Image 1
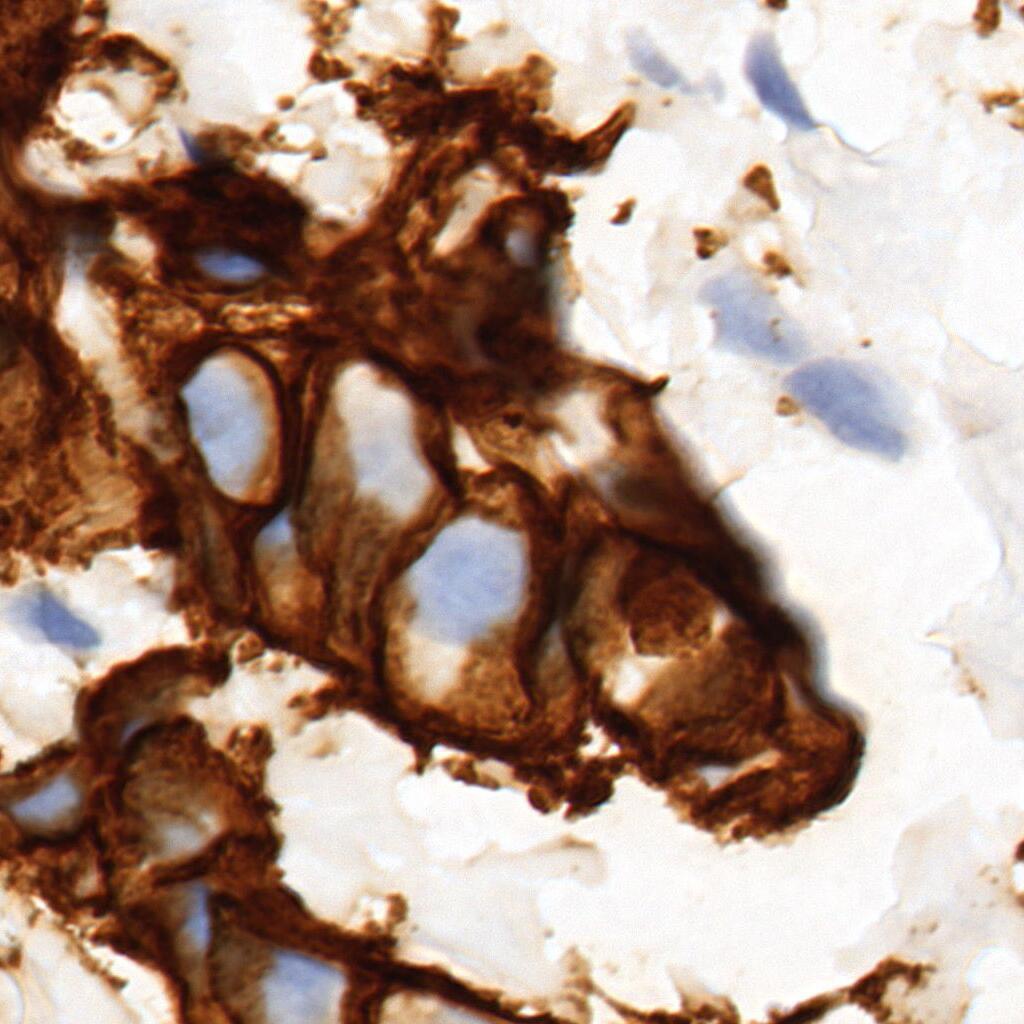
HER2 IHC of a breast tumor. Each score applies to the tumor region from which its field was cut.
{"region_her2_score": "3+", "interpretation": "positive"}
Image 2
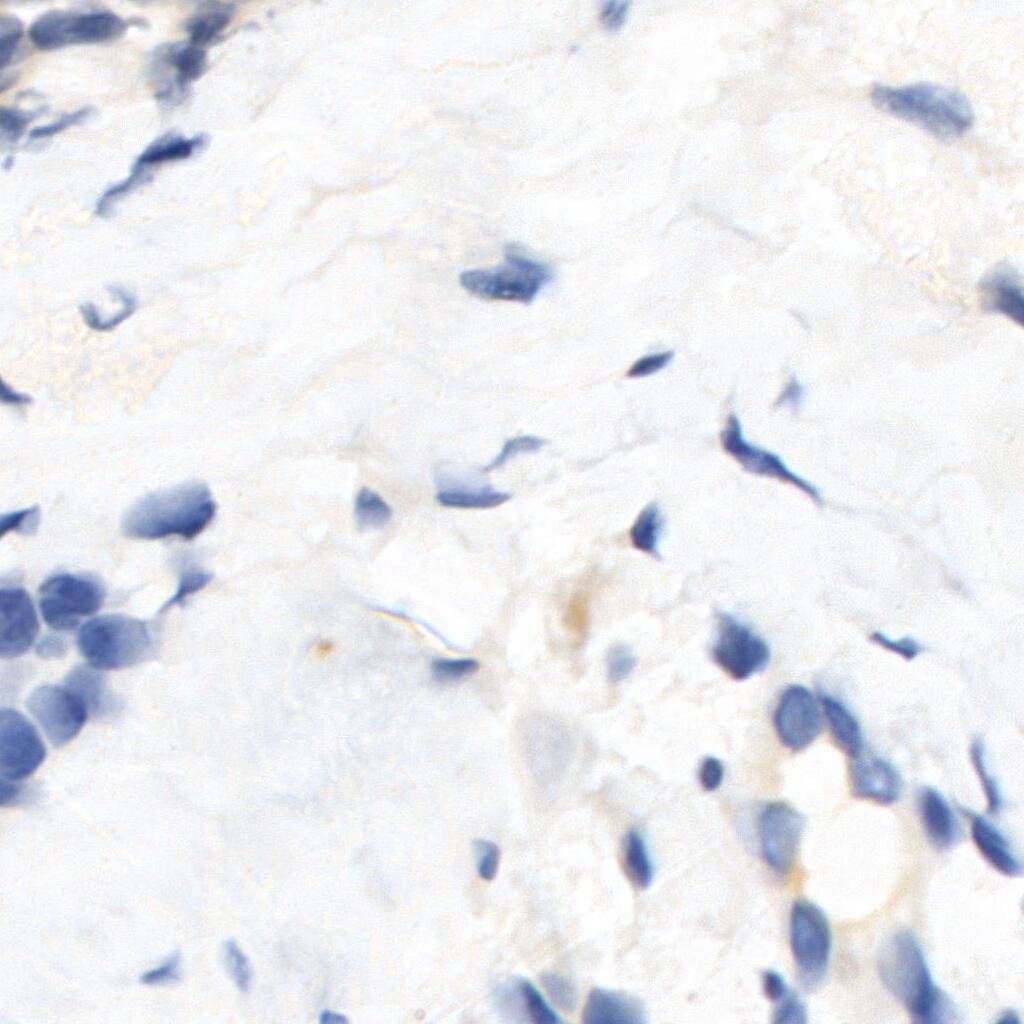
{"region_her2_ihc_score": "0", "interpretation": "negative"}
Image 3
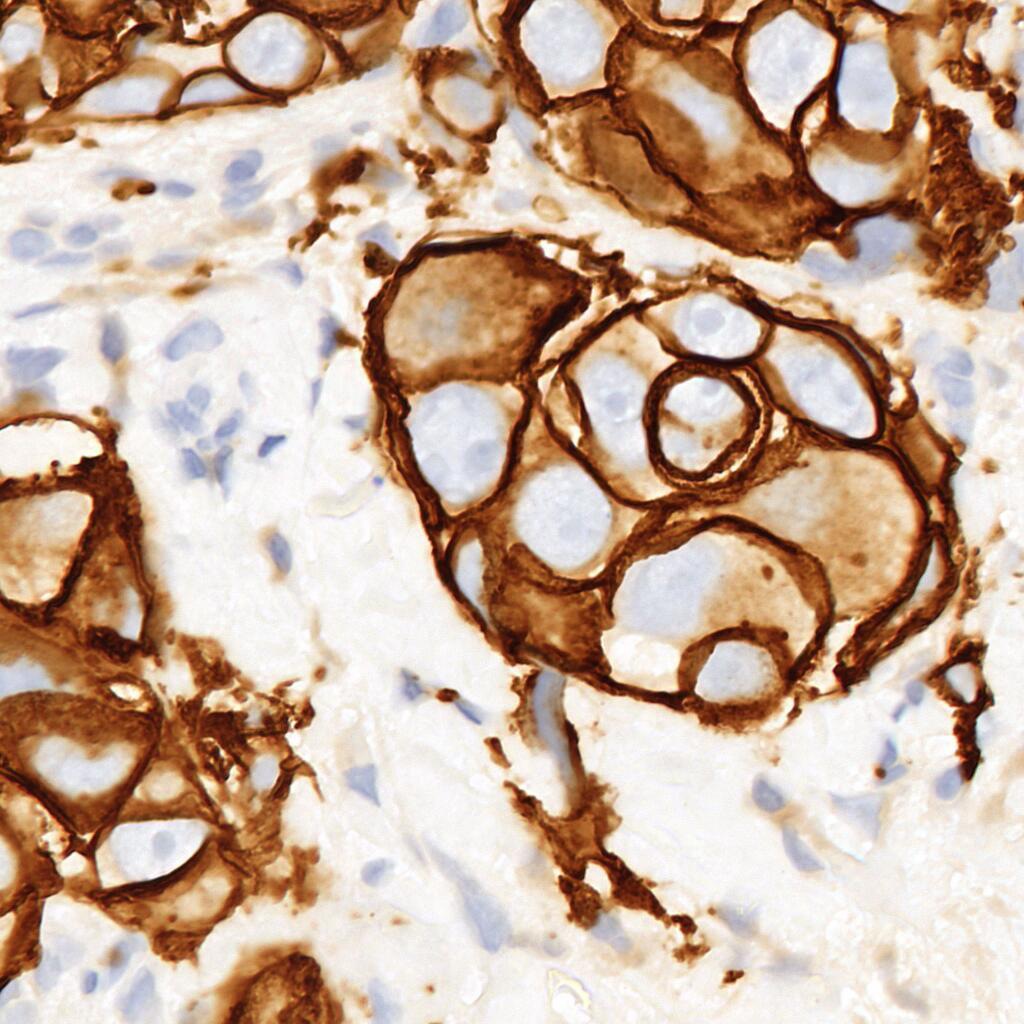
{"region_her2_ihc_score": "3+", "interpretation": "positive"}
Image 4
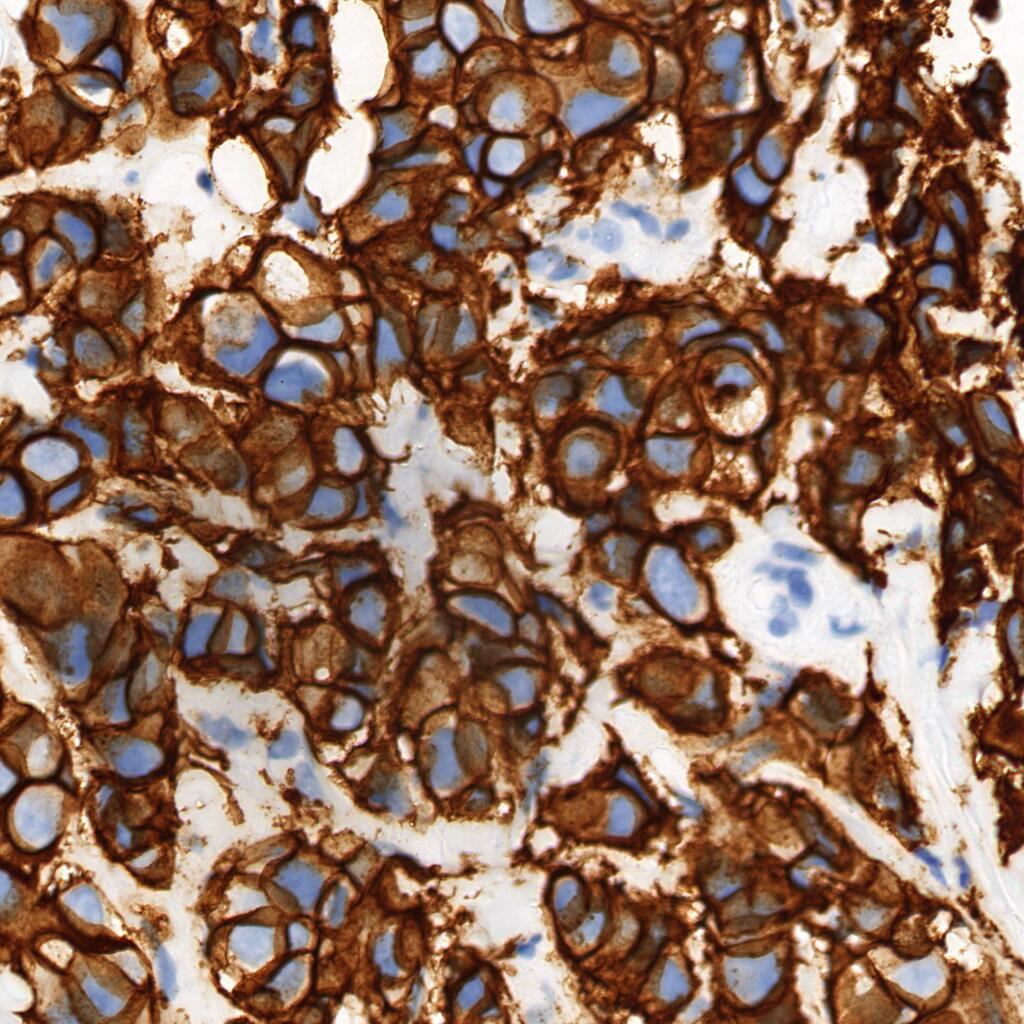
{"region_her2_ihc_score": "3+", "interpretation": "positive"}